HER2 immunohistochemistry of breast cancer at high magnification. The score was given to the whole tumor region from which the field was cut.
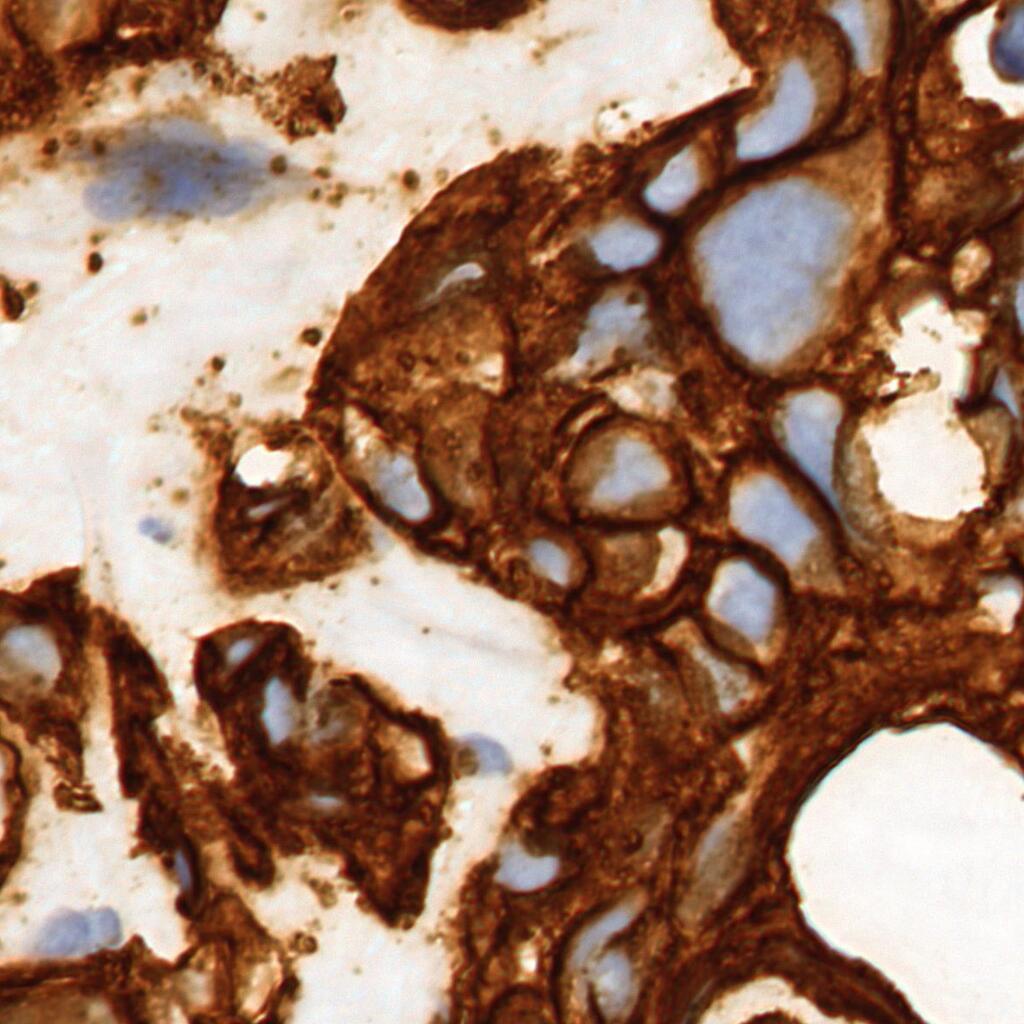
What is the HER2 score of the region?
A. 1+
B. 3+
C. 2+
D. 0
B. 3+